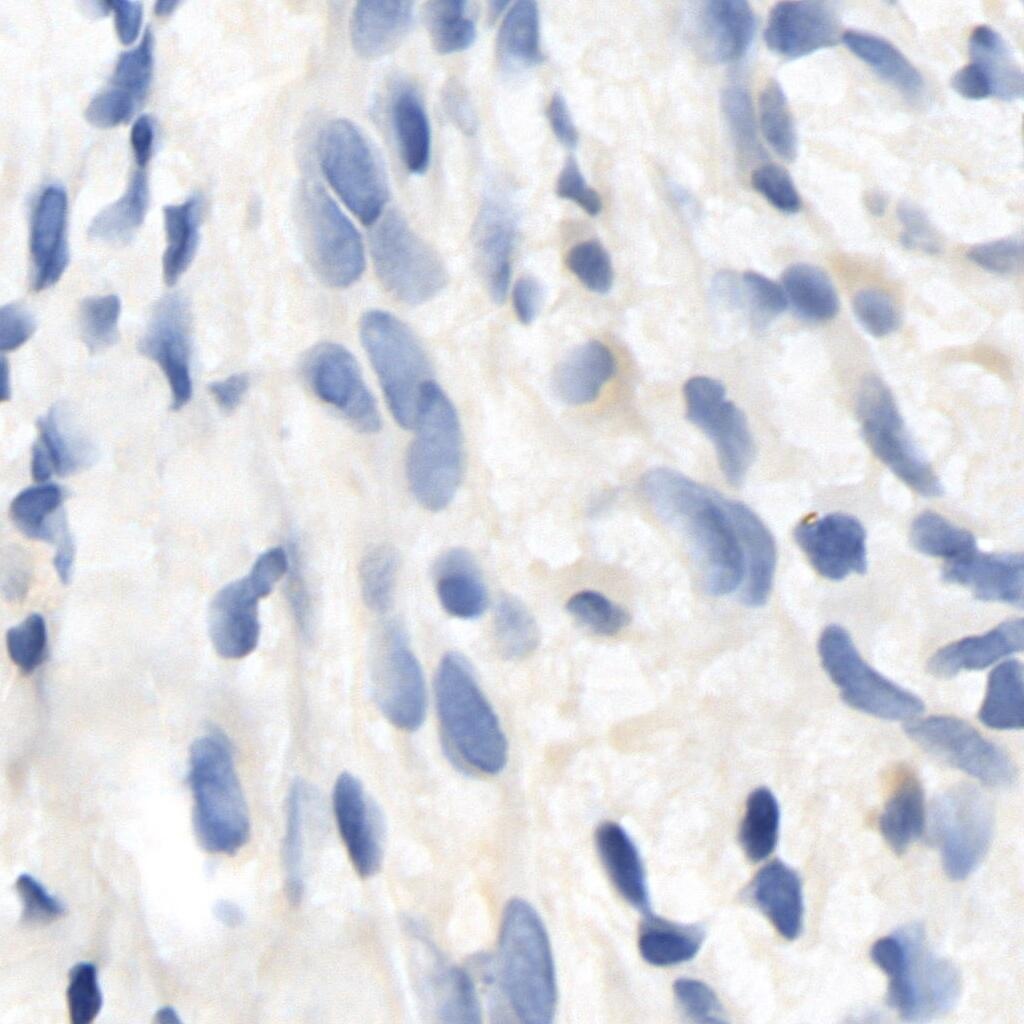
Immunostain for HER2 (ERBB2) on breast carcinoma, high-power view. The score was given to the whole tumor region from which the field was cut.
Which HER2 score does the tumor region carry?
The region is negative for HER2 by immunohistochemistry (score 0).